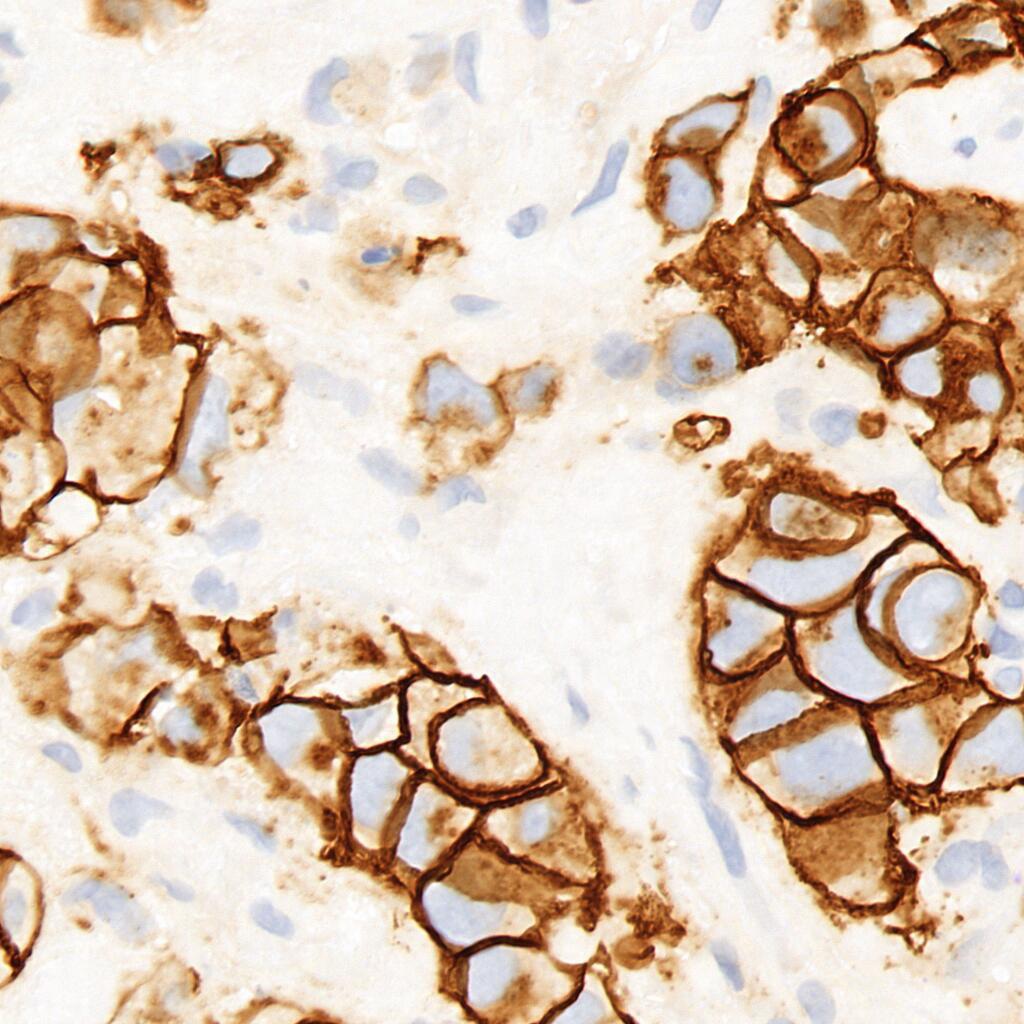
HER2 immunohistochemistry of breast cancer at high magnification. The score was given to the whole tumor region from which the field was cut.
Region's HER2 IHC score: 3+ (positive).